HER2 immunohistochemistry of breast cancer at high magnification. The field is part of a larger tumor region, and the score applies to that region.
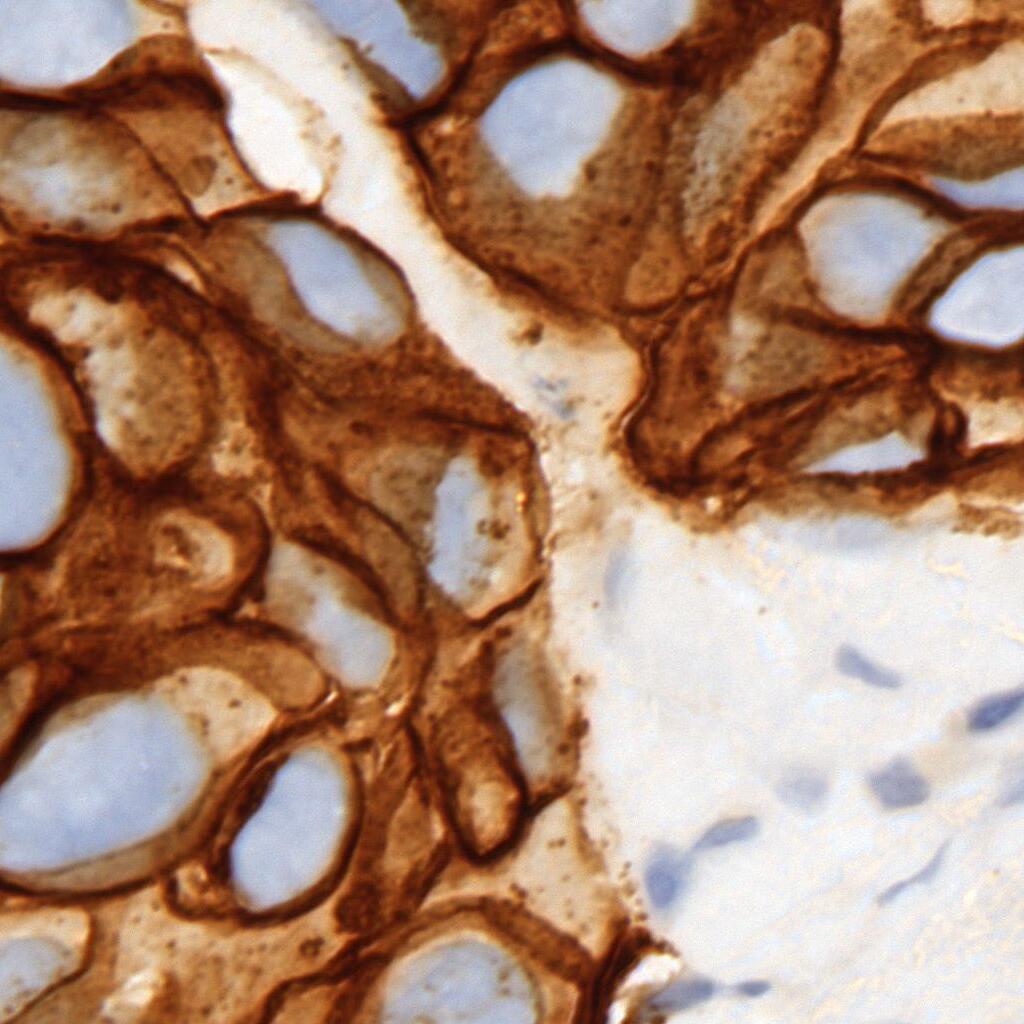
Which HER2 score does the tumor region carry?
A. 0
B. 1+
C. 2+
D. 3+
D. 3+